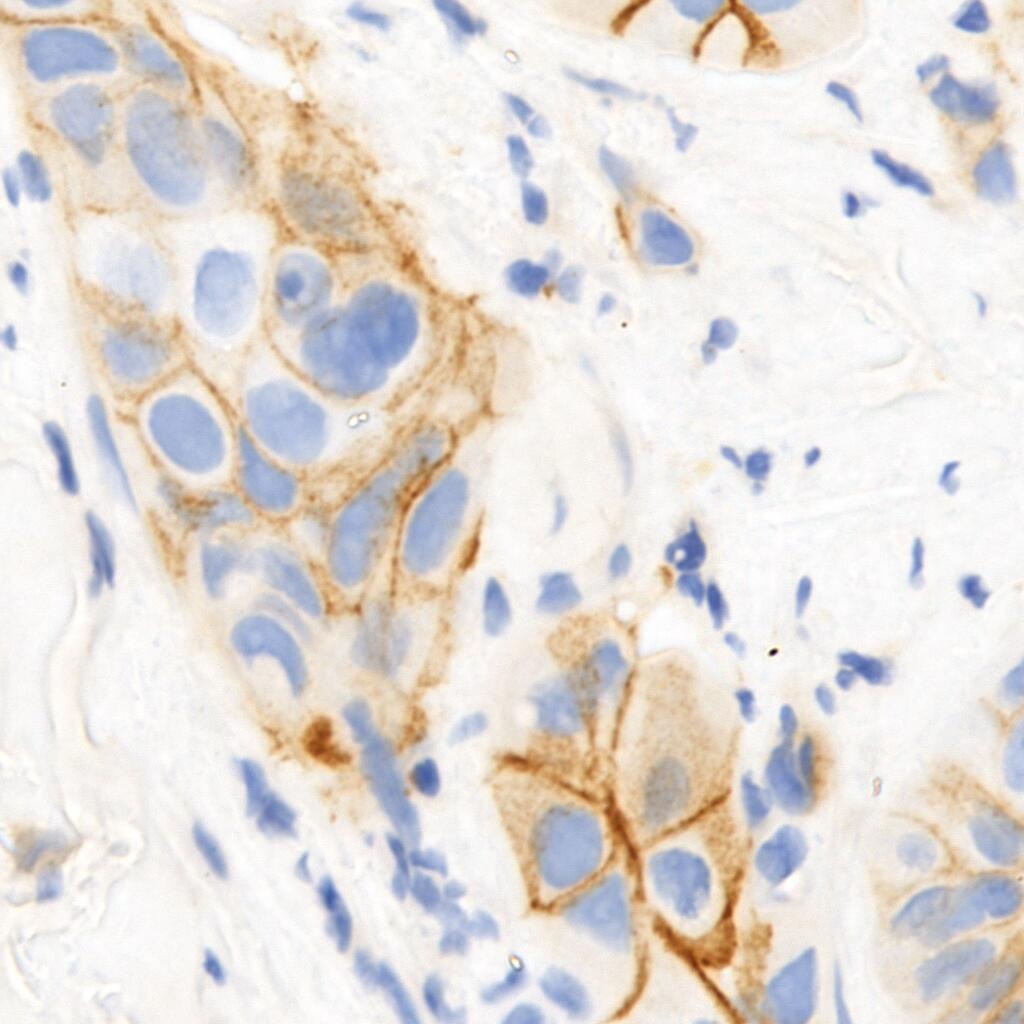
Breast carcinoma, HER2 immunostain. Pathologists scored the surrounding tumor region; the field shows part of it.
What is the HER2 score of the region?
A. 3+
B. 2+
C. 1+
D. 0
B. 2+